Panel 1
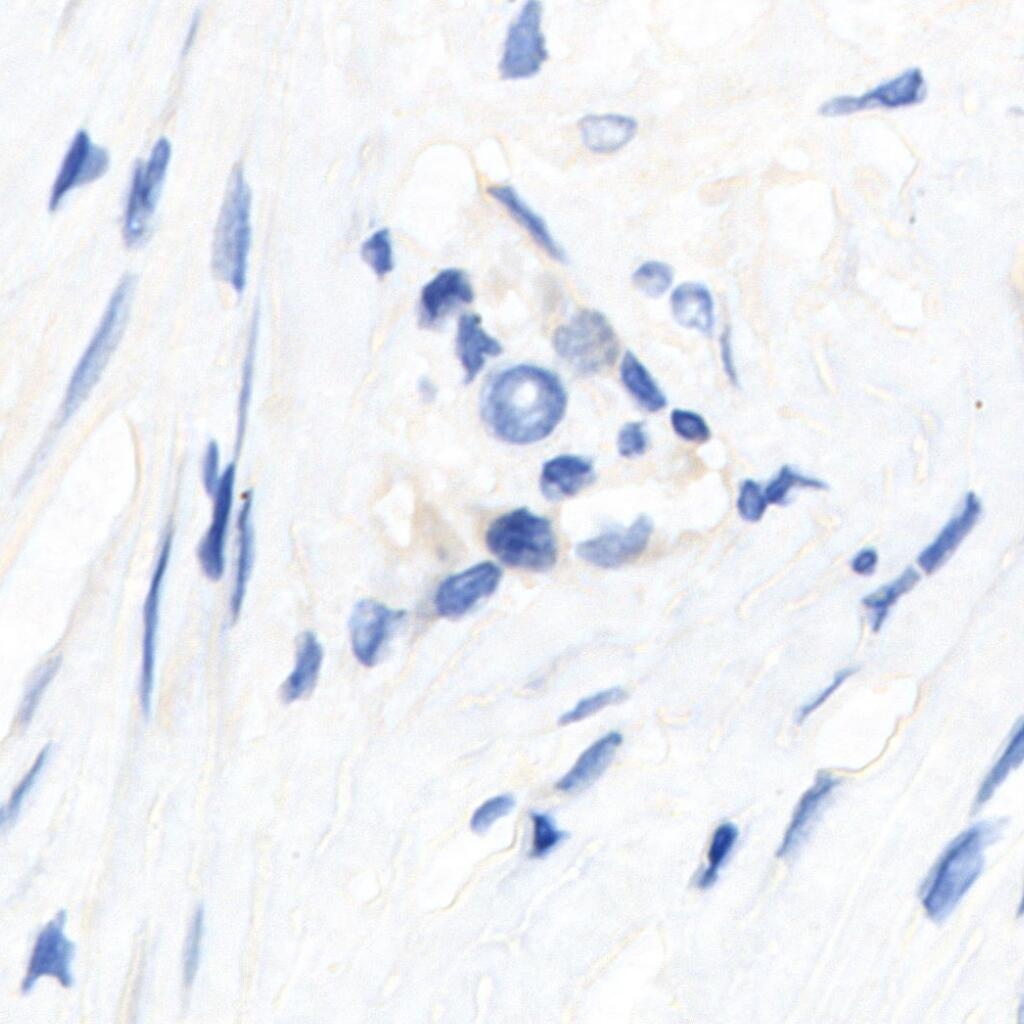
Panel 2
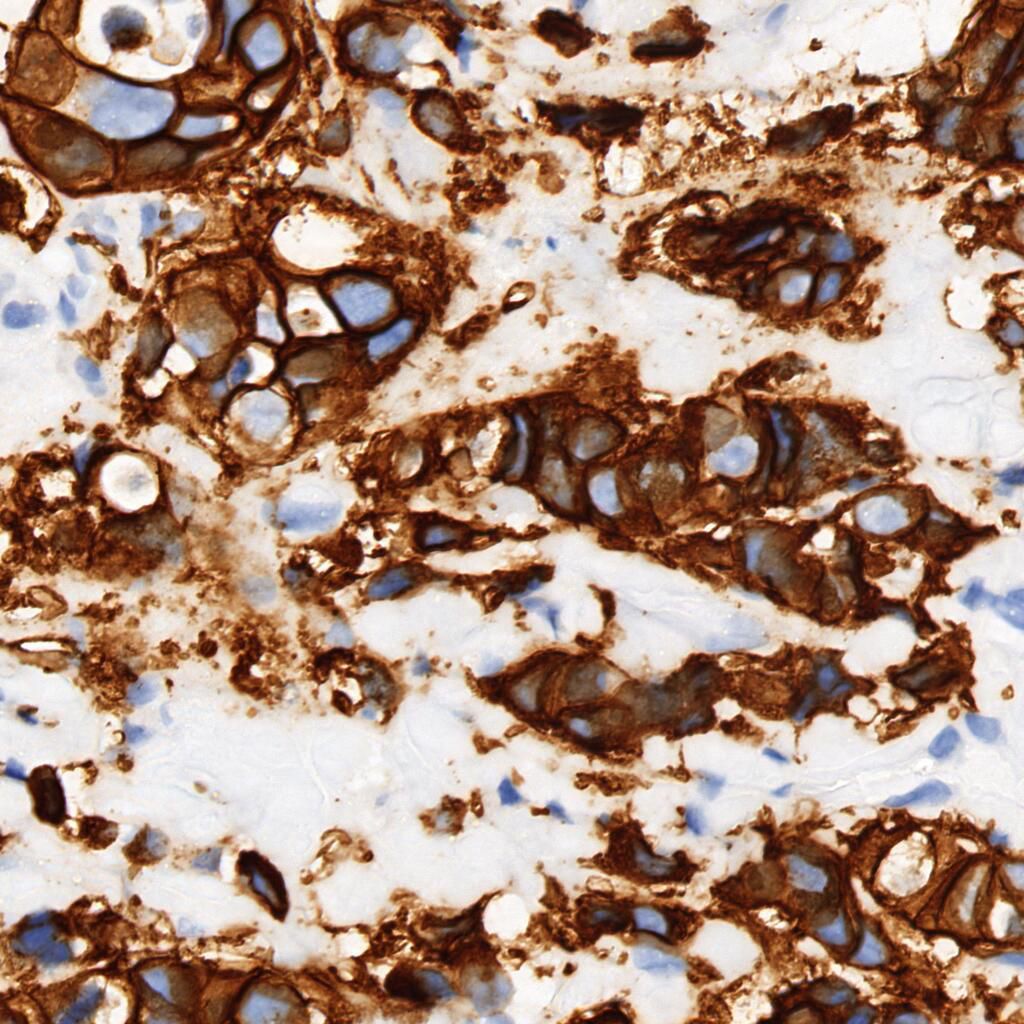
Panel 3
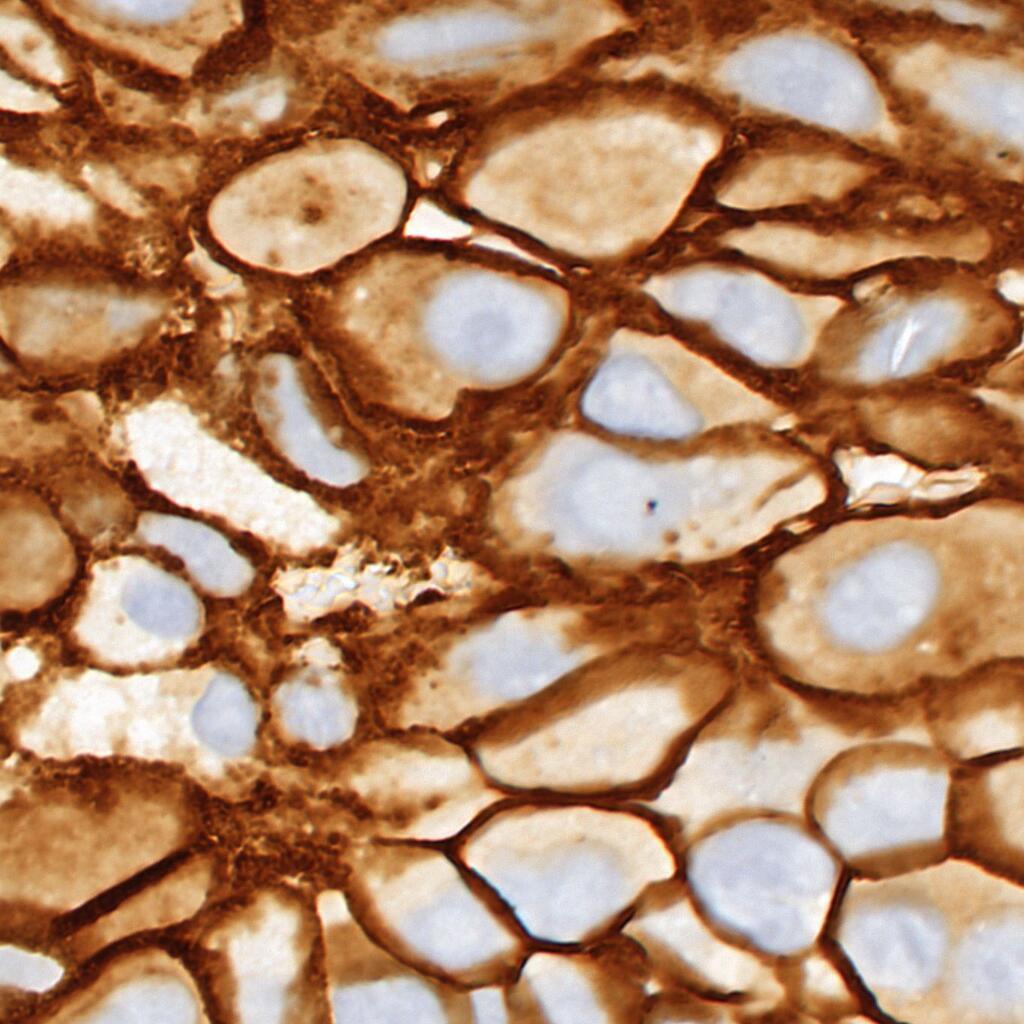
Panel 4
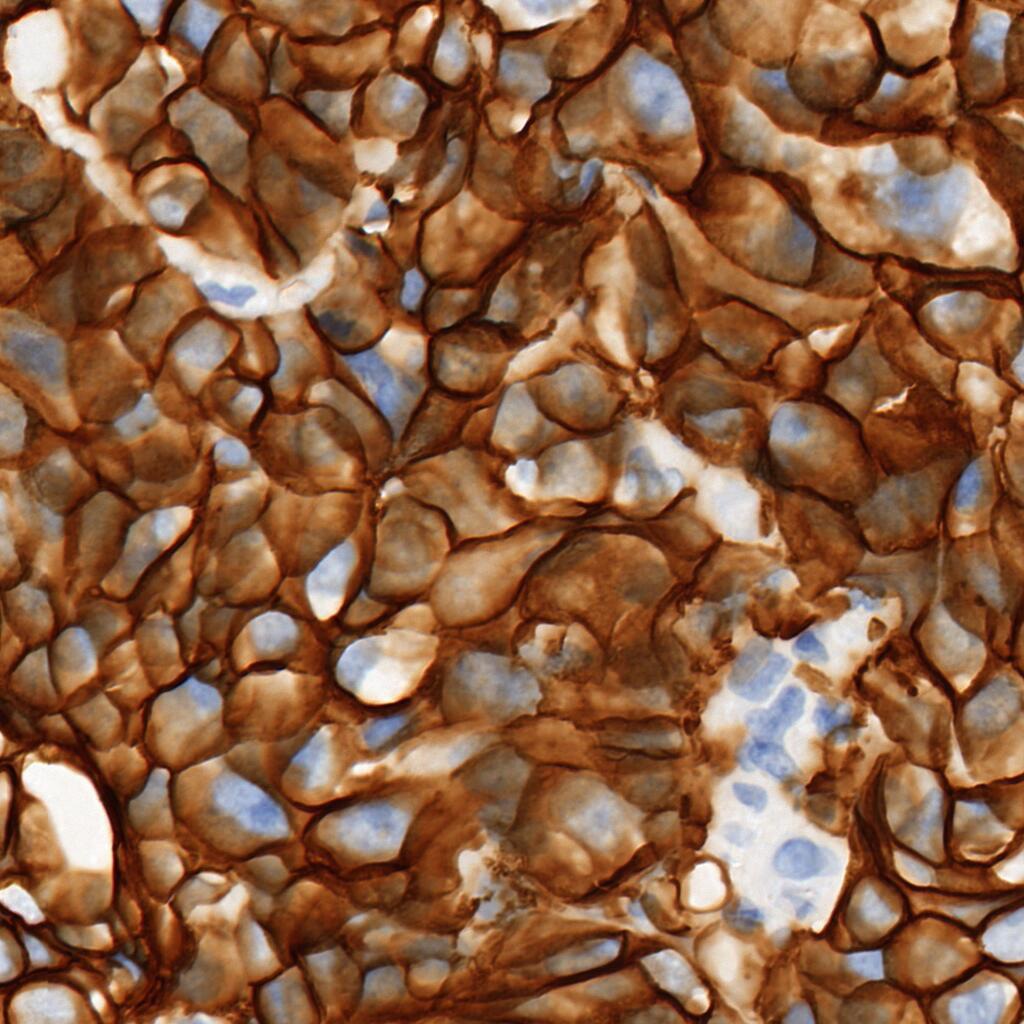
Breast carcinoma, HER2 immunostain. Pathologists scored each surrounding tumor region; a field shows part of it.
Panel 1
{"region_her2_ihc_score": "0", "interpretation": "negative"}
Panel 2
{"region_her2_ihc_score": "3+", "interpretation": "positive"}
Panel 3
{"region_her2_ihc_score": "3+", "interpretation": "positive"}
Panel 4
{"region_her2_ihc_score": "3+", "interpretation": "positive"}